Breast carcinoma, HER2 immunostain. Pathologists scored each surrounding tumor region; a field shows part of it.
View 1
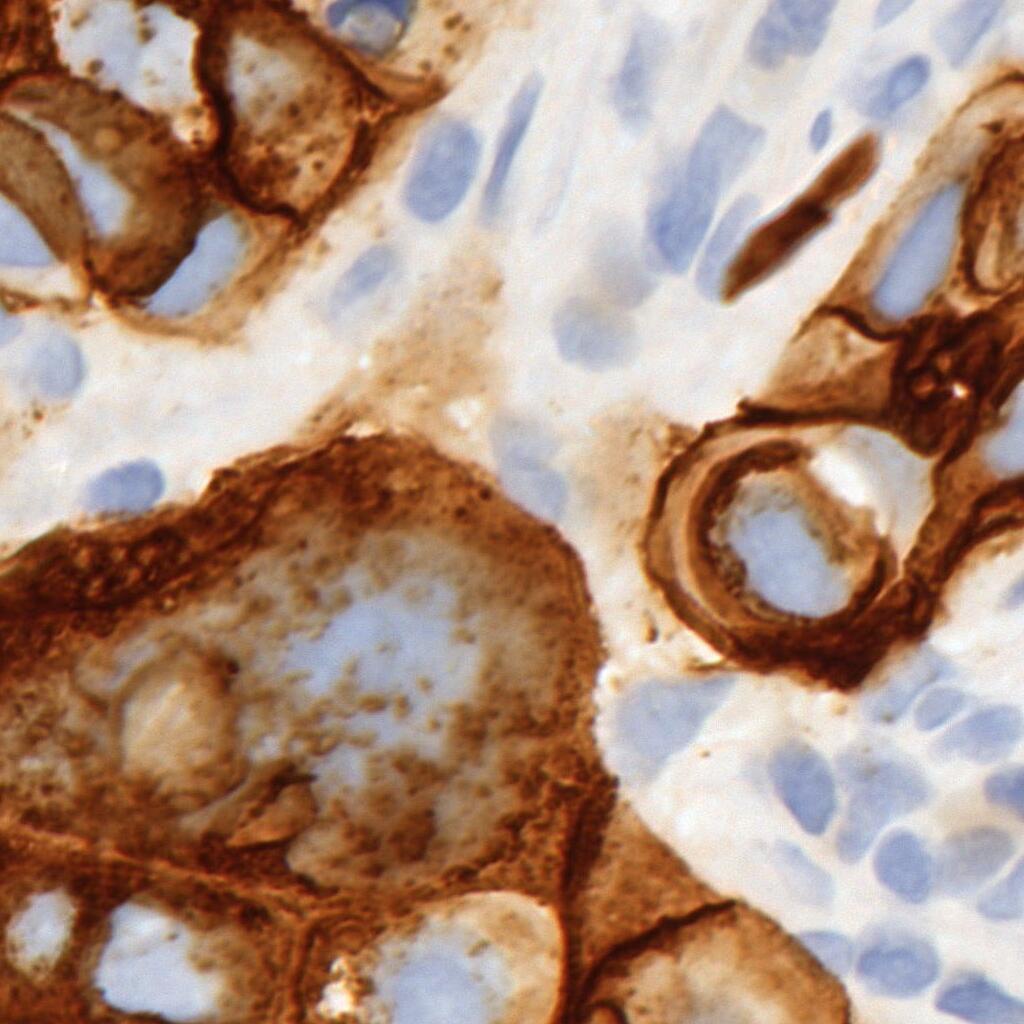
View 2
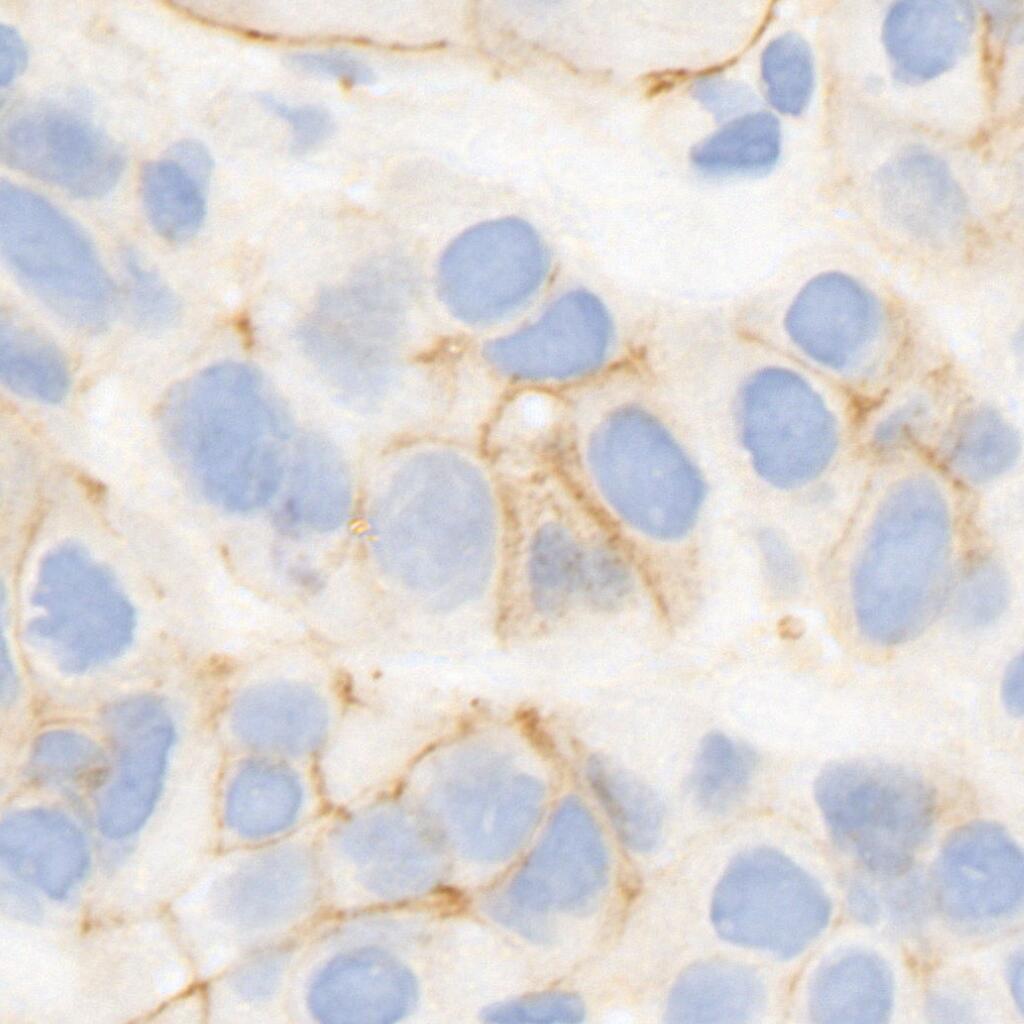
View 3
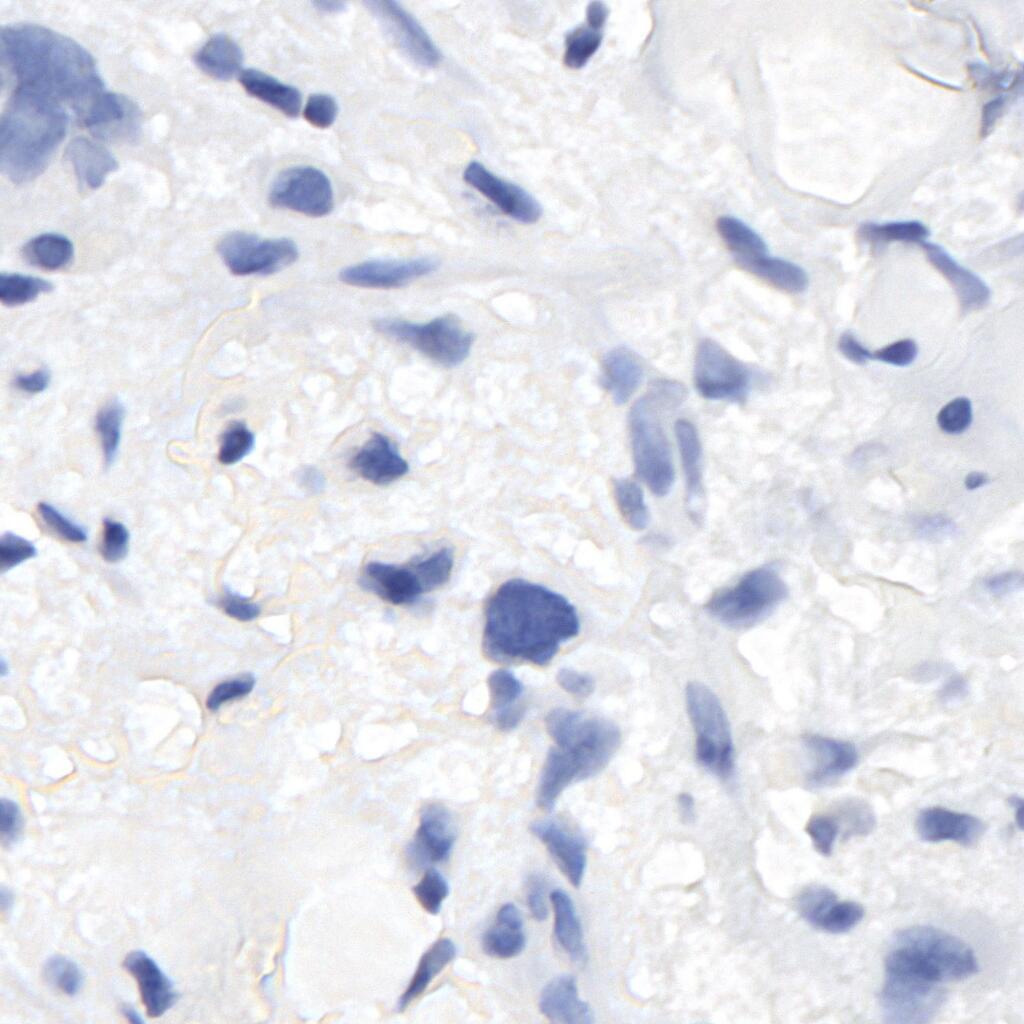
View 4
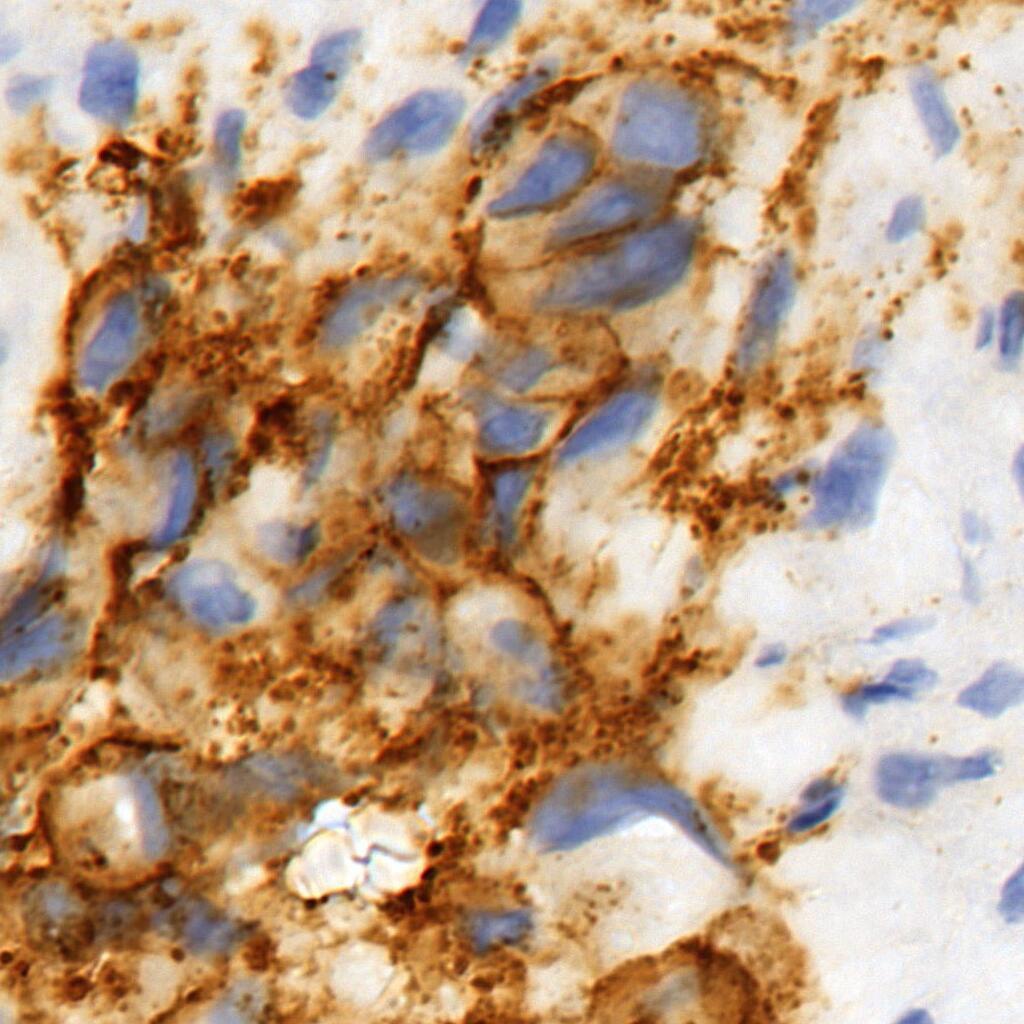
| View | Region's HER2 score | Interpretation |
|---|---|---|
| 1 | 3+ | positive |
| 2 | 1+ | negative |
| 3 | 0 | negative |
| 4 | 3+ | positive |